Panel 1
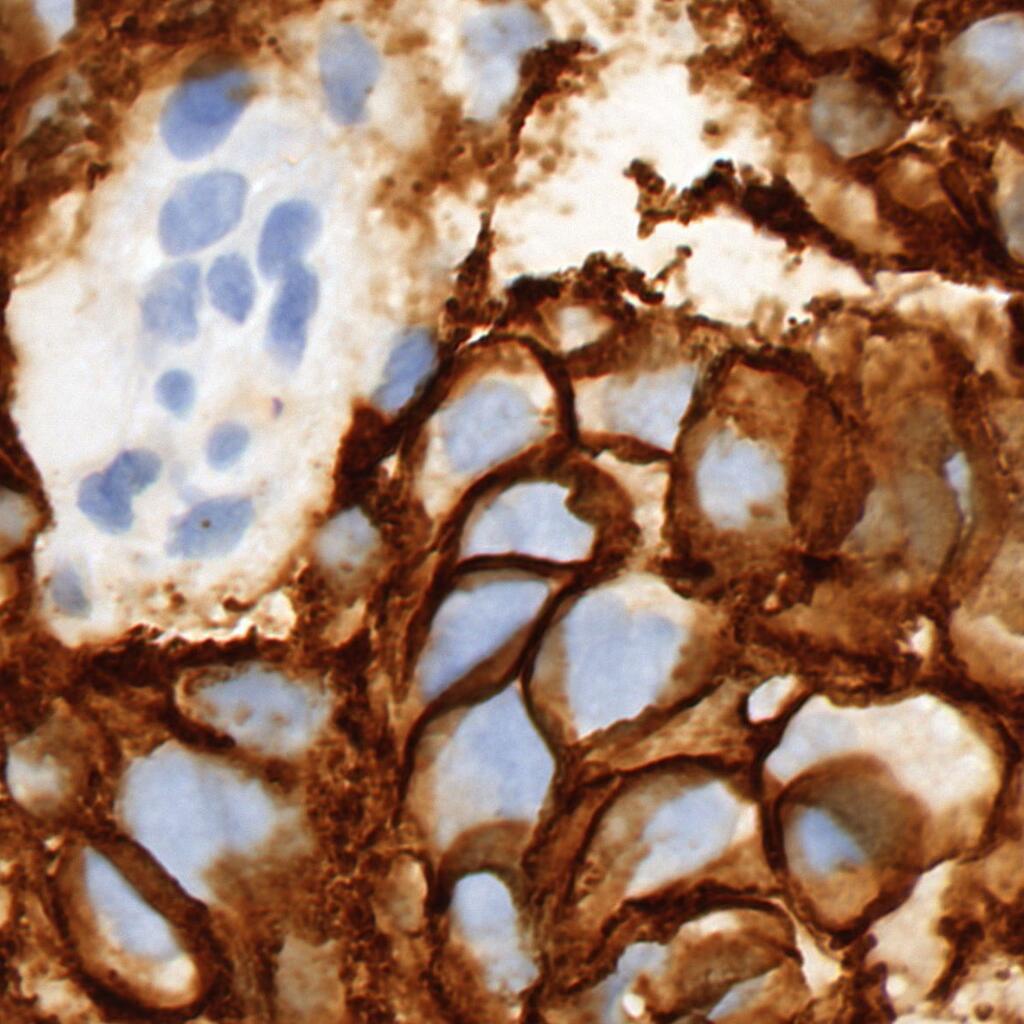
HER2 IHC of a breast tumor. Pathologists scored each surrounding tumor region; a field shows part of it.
IHC score of the tumor region: 3+
Interpretation: positive
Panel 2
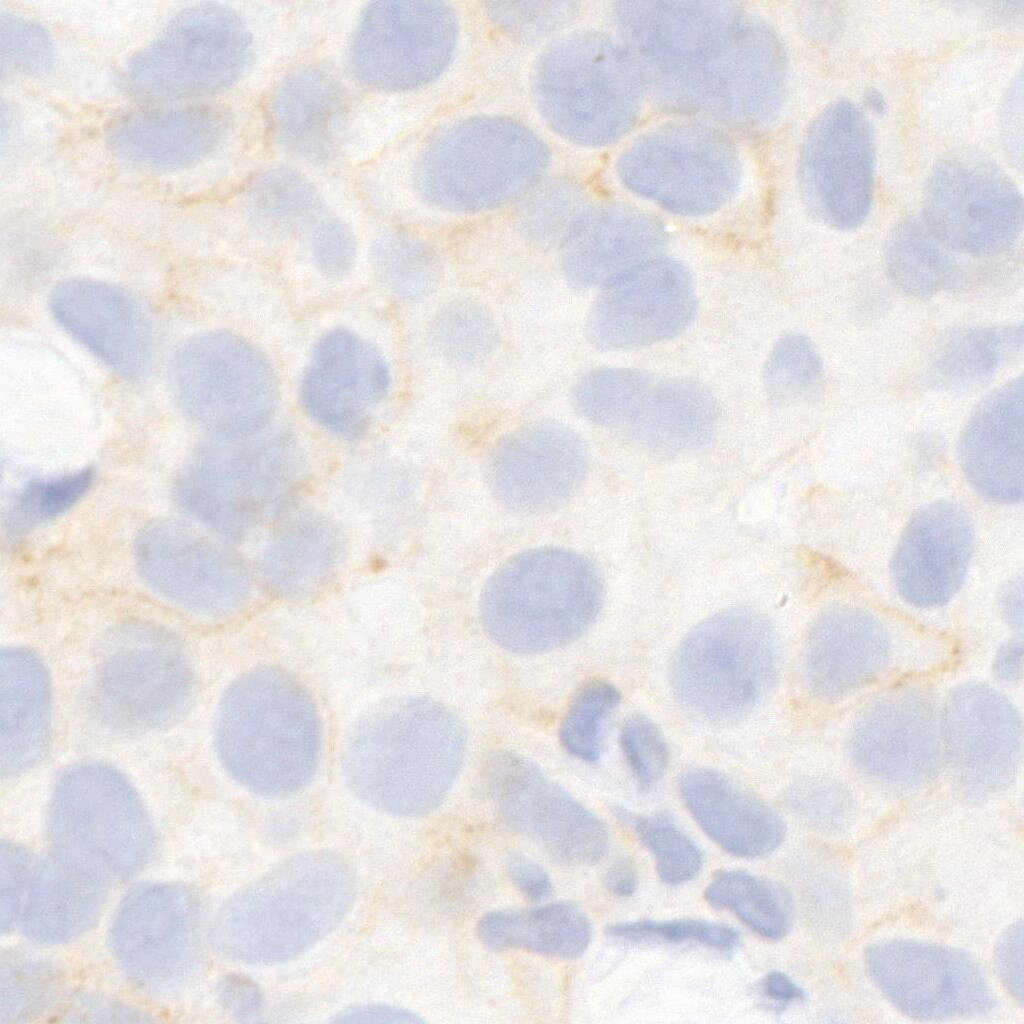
IHC score of the tumor region: 1+
Interpretation: negative